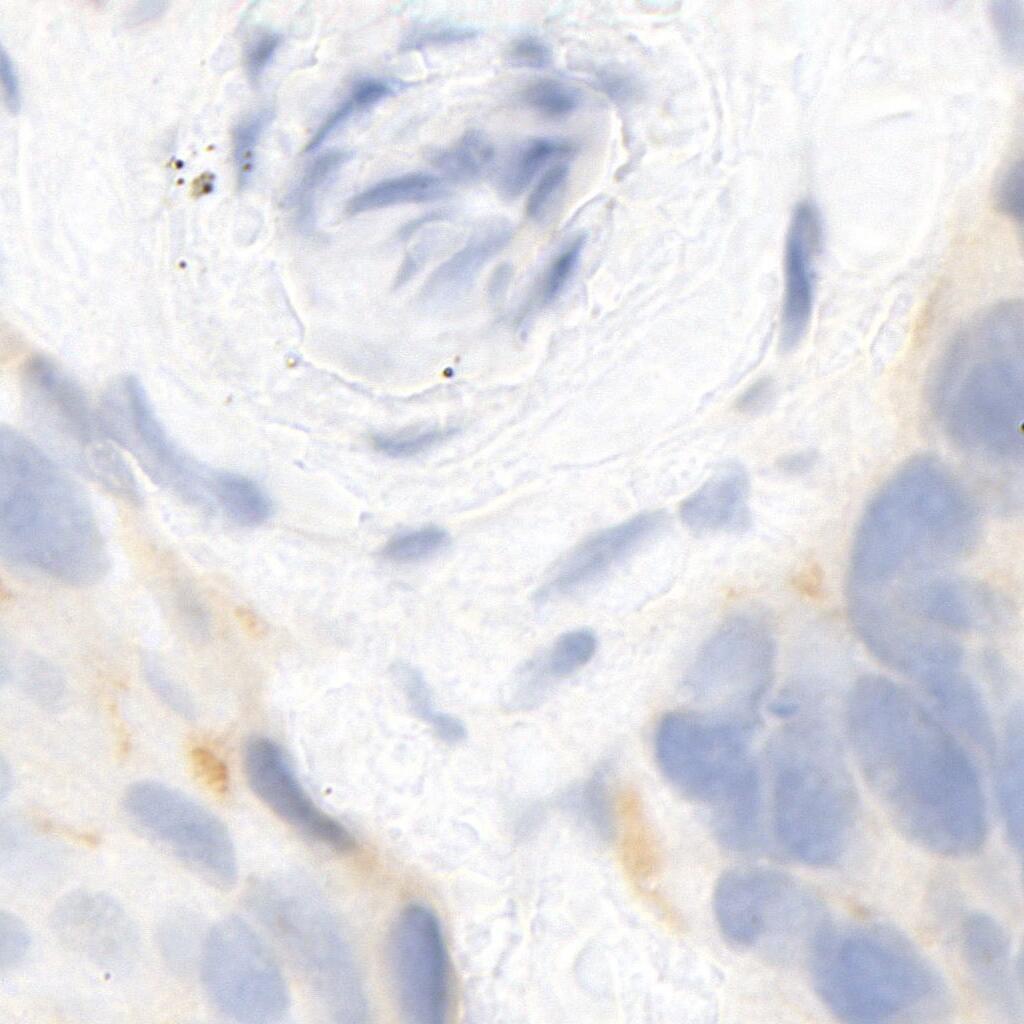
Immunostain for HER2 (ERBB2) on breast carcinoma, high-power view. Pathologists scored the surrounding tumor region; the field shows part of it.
HER2 score of the region: 0
Interpretation: negative